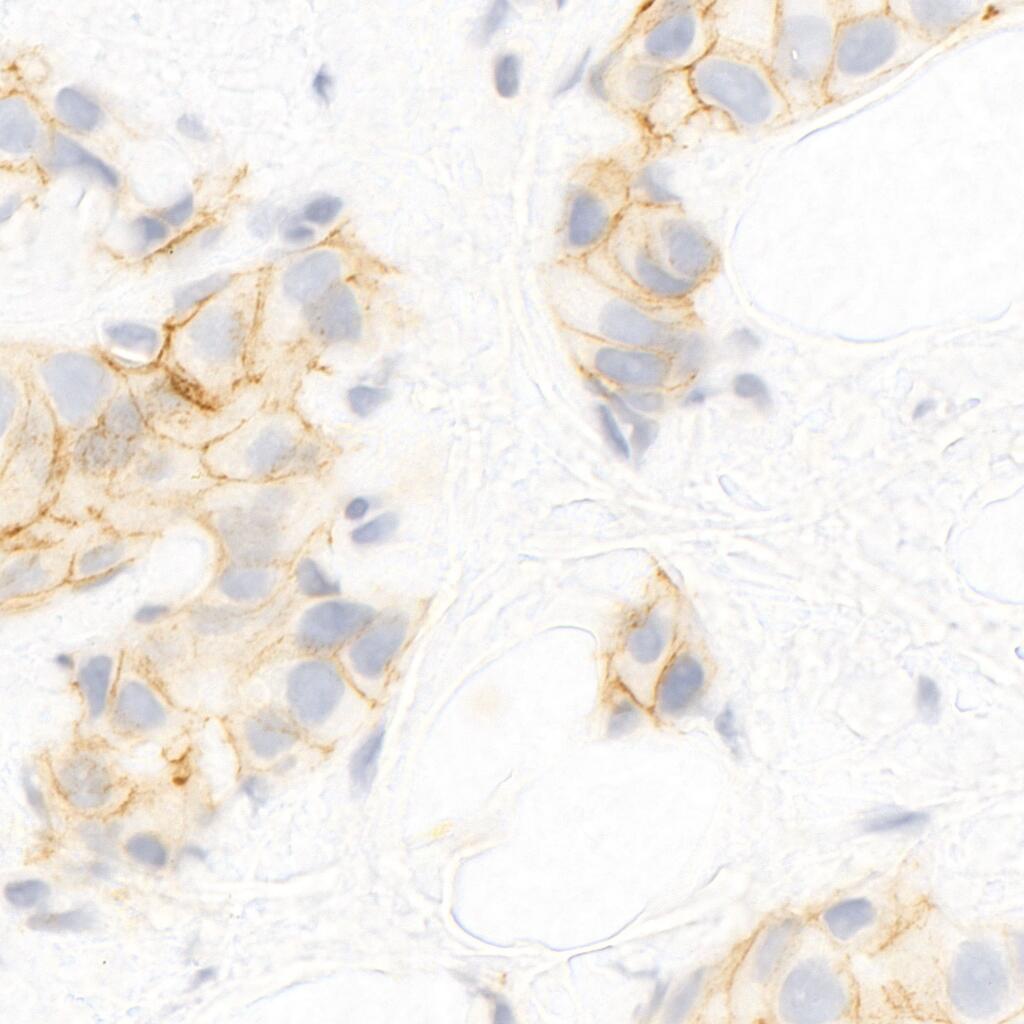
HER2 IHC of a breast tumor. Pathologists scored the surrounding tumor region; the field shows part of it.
HER2 score of the region: 1+
Interpretation: negative